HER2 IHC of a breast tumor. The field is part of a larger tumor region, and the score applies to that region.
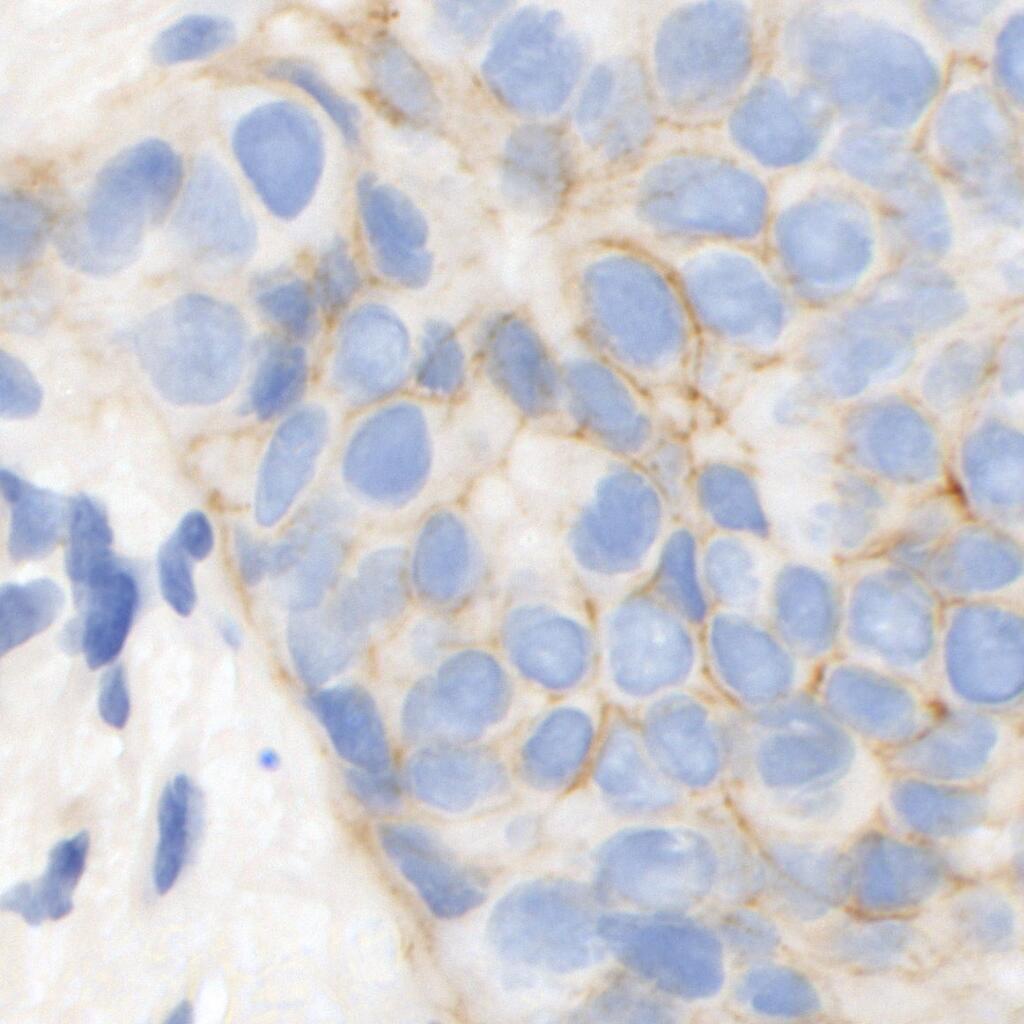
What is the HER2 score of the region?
The region scores 1+, a score defined as faint or weak, incomplete membrane staining. The result is negative.